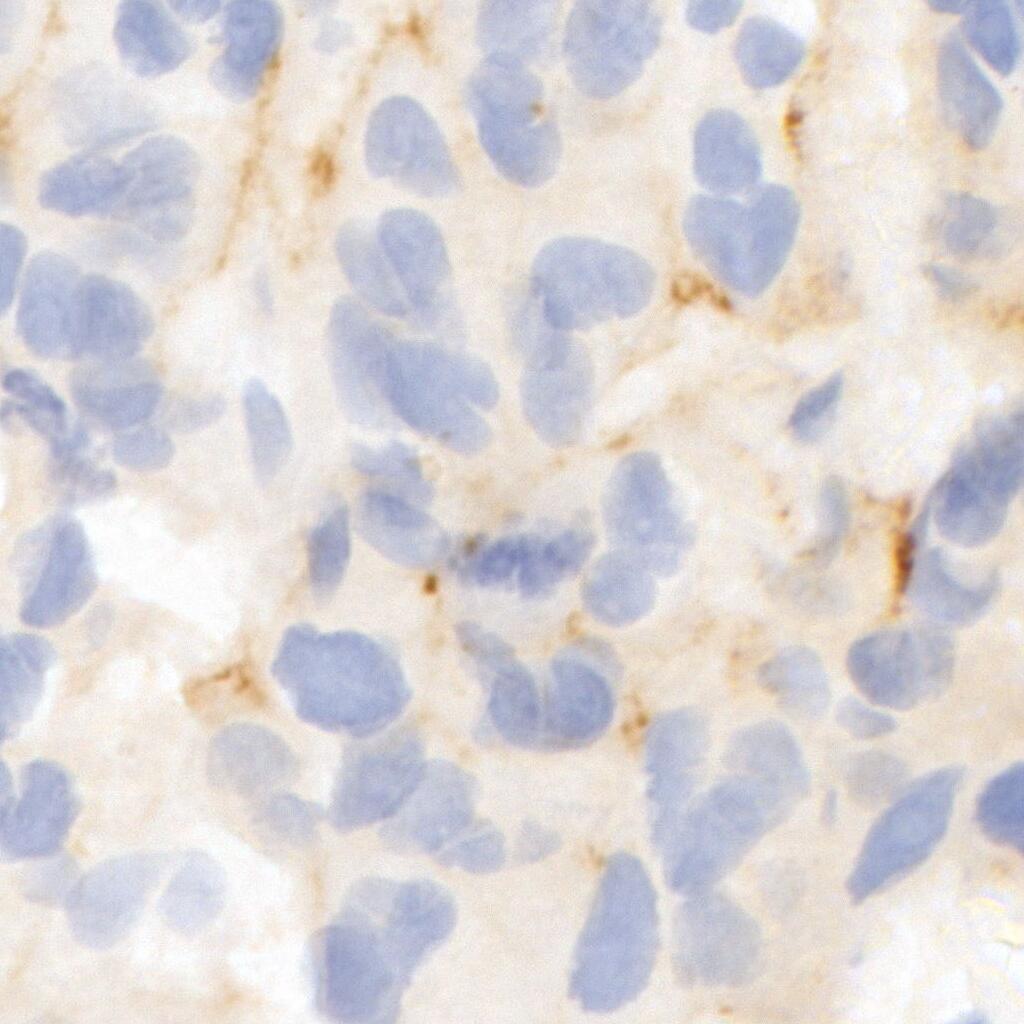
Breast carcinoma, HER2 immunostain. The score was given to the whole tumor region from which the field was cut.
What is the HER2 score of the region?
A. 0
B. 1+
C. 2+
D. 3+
B. 1+